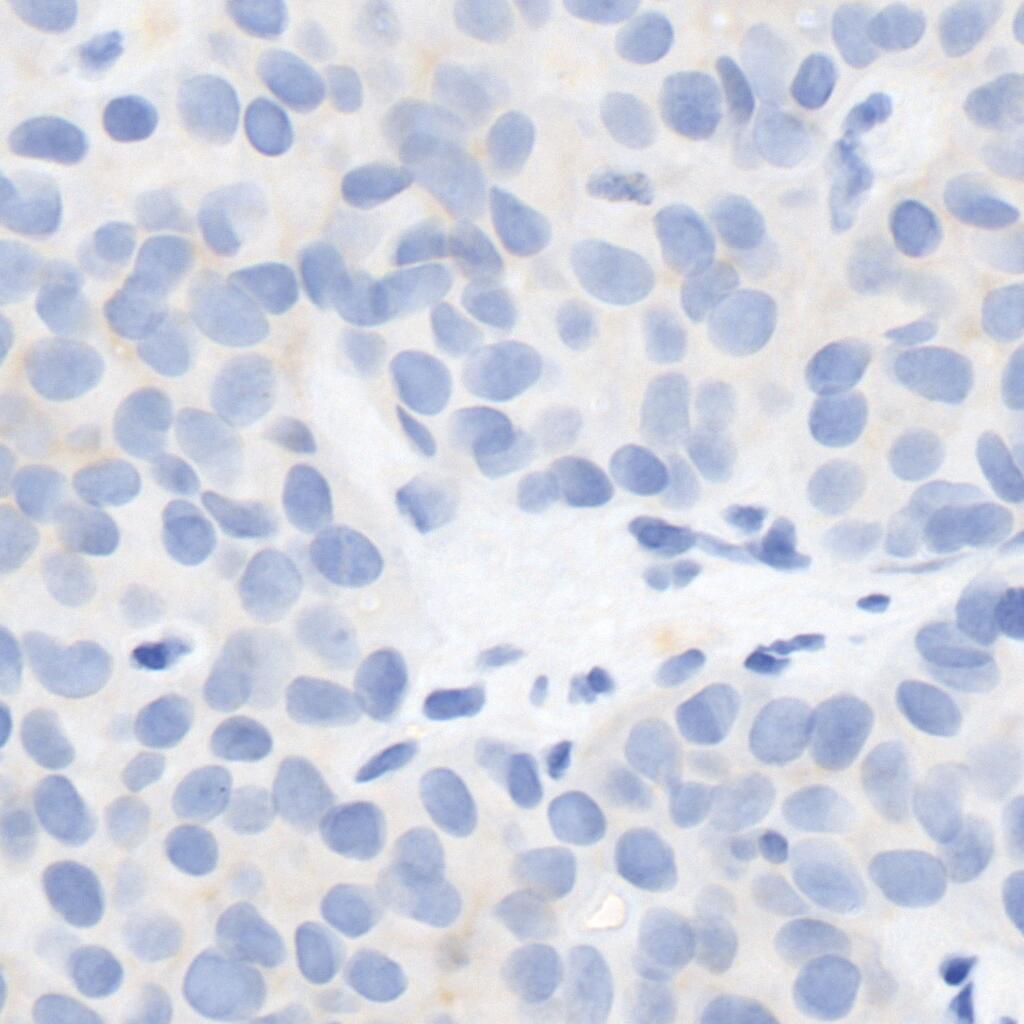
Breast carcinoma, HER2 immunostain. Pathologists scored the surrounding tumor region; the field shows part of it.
IHC score of the tumor region: 0
Interpretation: negative